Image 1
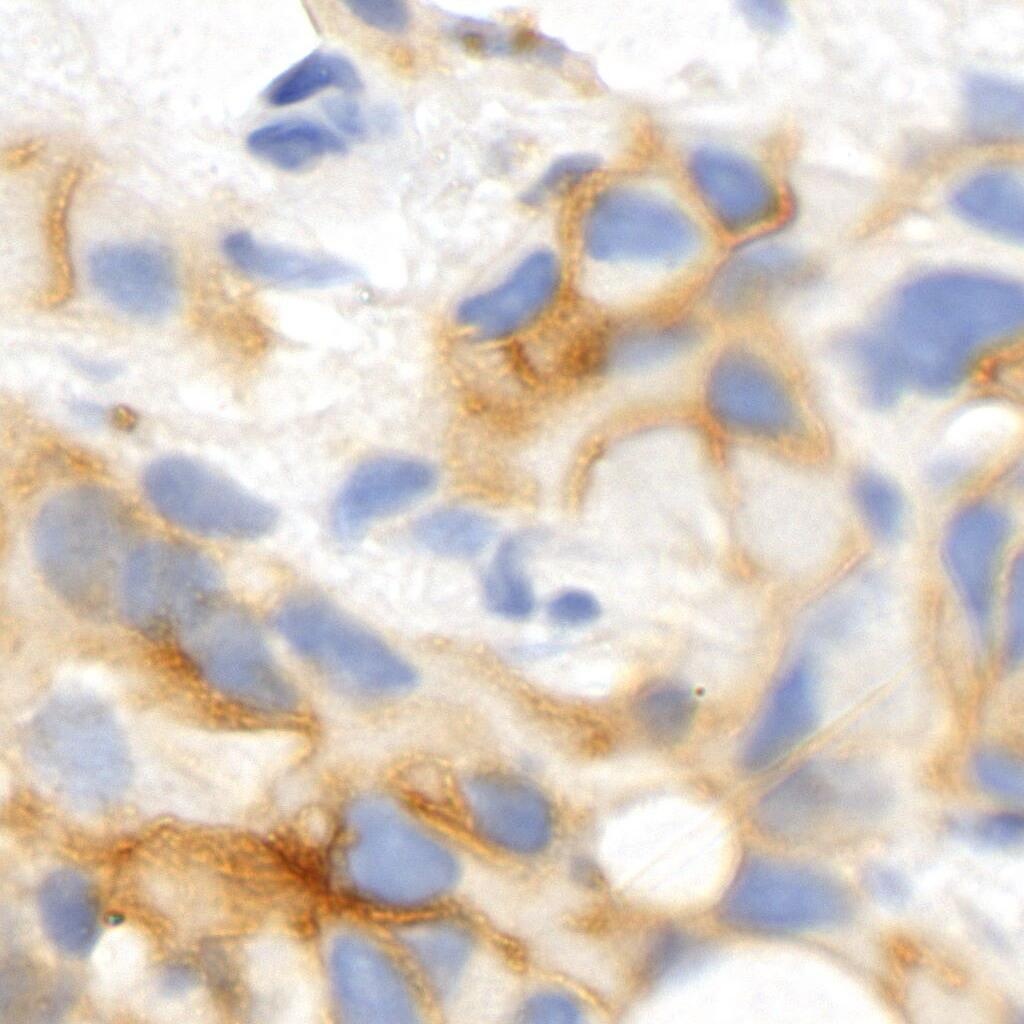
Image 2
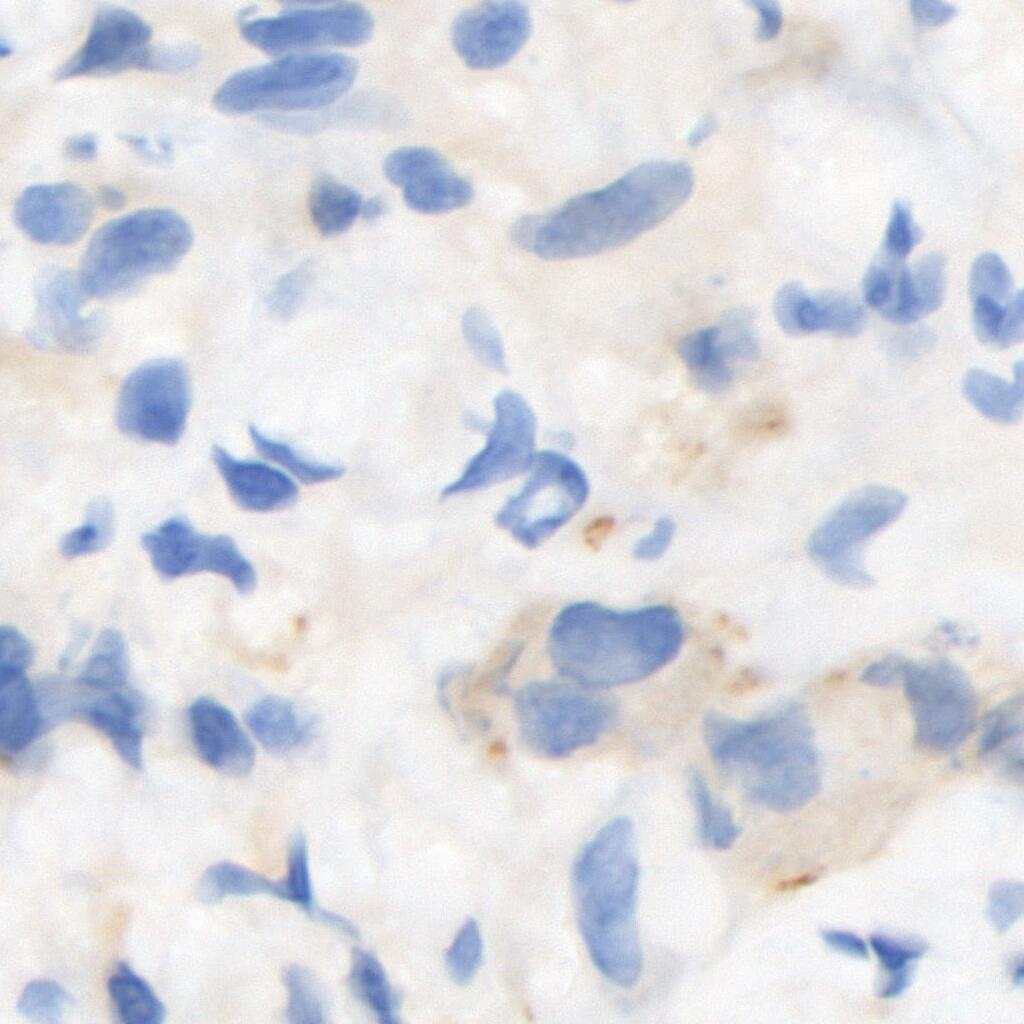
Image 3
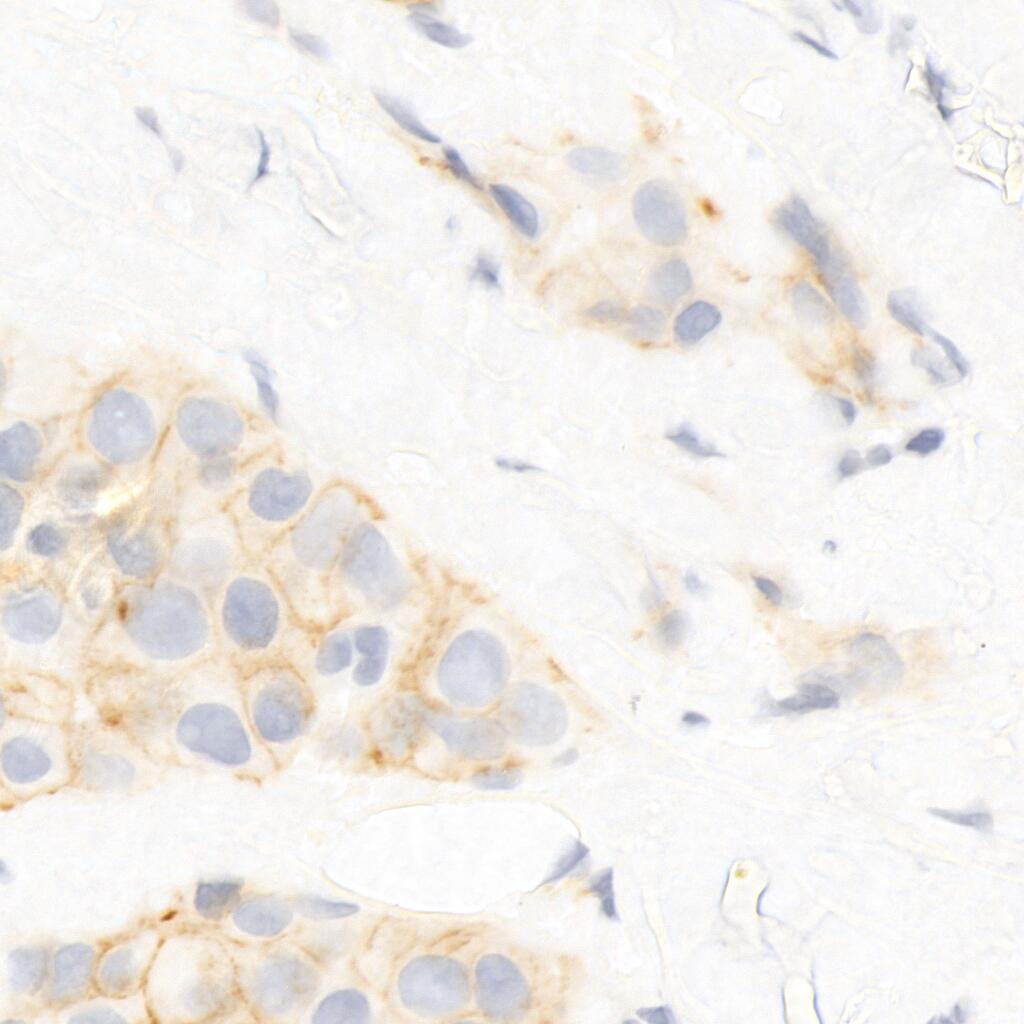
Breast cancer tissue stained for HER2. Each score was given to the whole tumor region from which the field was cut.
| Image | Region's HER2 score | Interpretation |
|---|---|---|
| 1 | 2+ | equivocal |
| 2 | 0 | negative |
| 3 | 1+ | negative |